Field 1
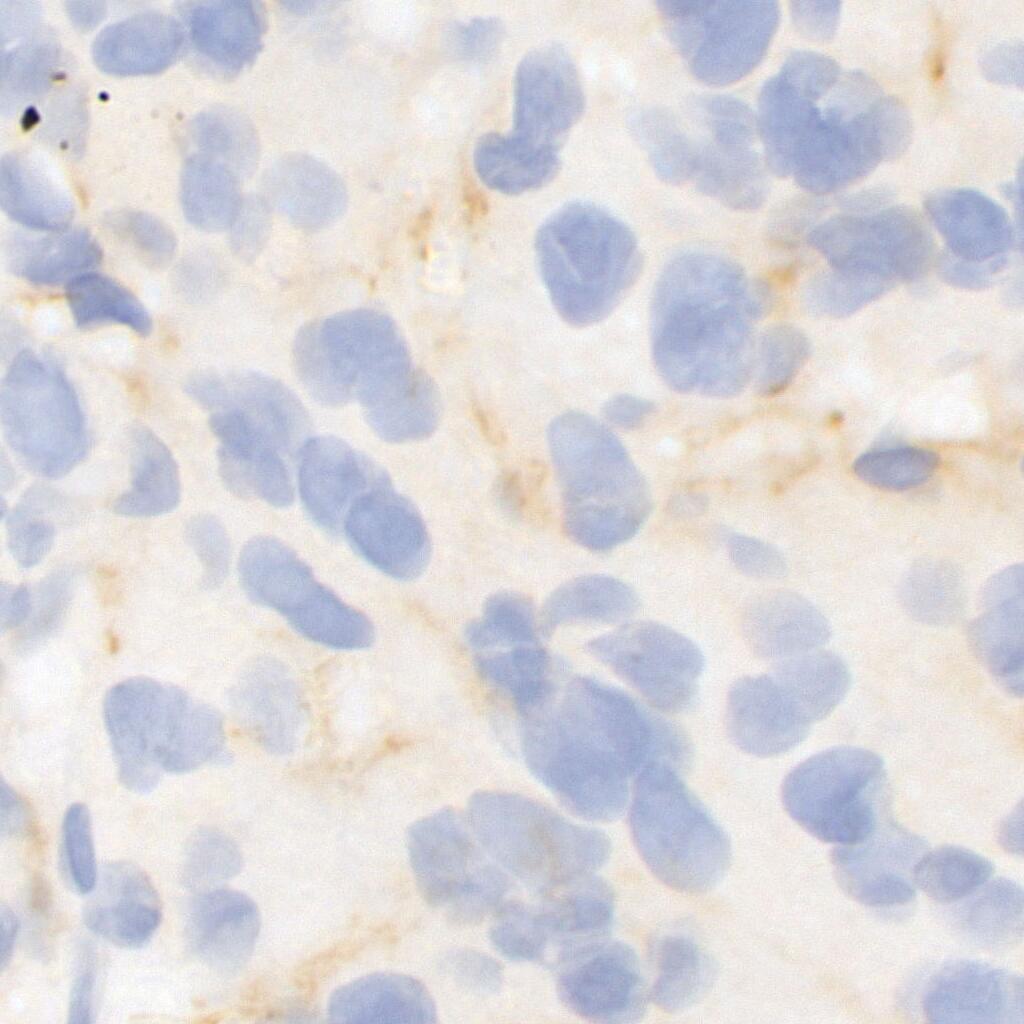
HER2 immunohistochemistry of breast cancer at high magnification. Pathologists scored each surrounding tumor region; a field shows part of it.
The region is negative for HER2 by immunohistochemistry (score 1+).
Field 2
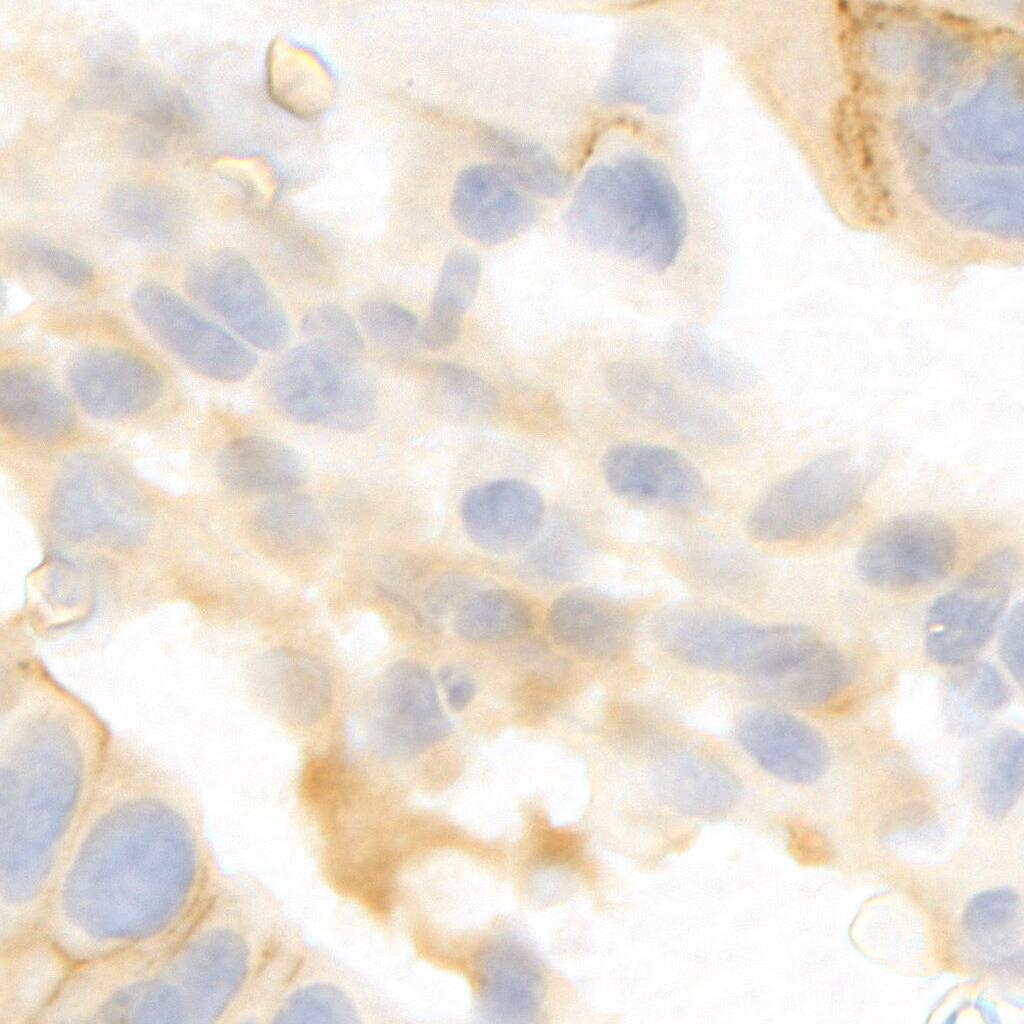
The region scores 1+, a score defined as faint or weak, incomplete membrane staining. The result is negative.
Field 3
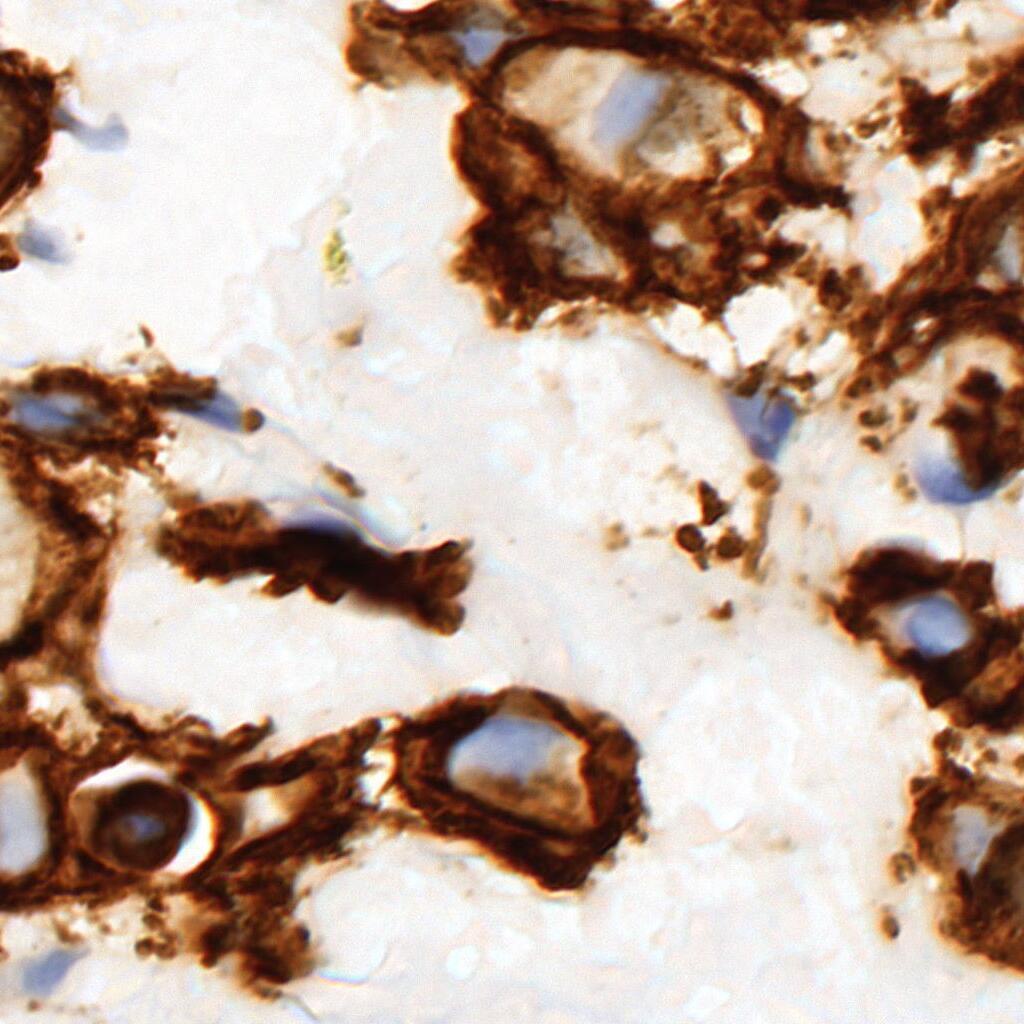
Region's HER2 IHC score: 3+ (positive).
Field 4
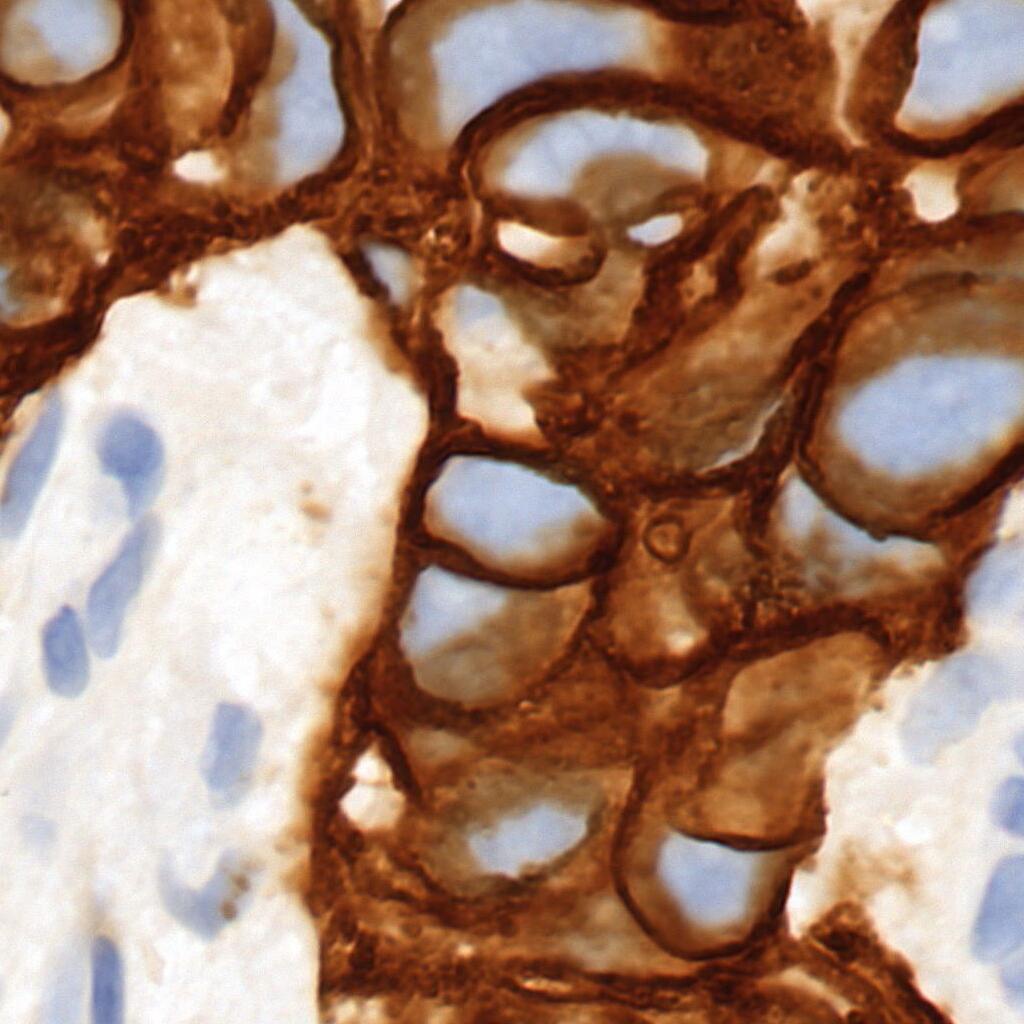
Region's HER2 IHC score: 3+ (positive).